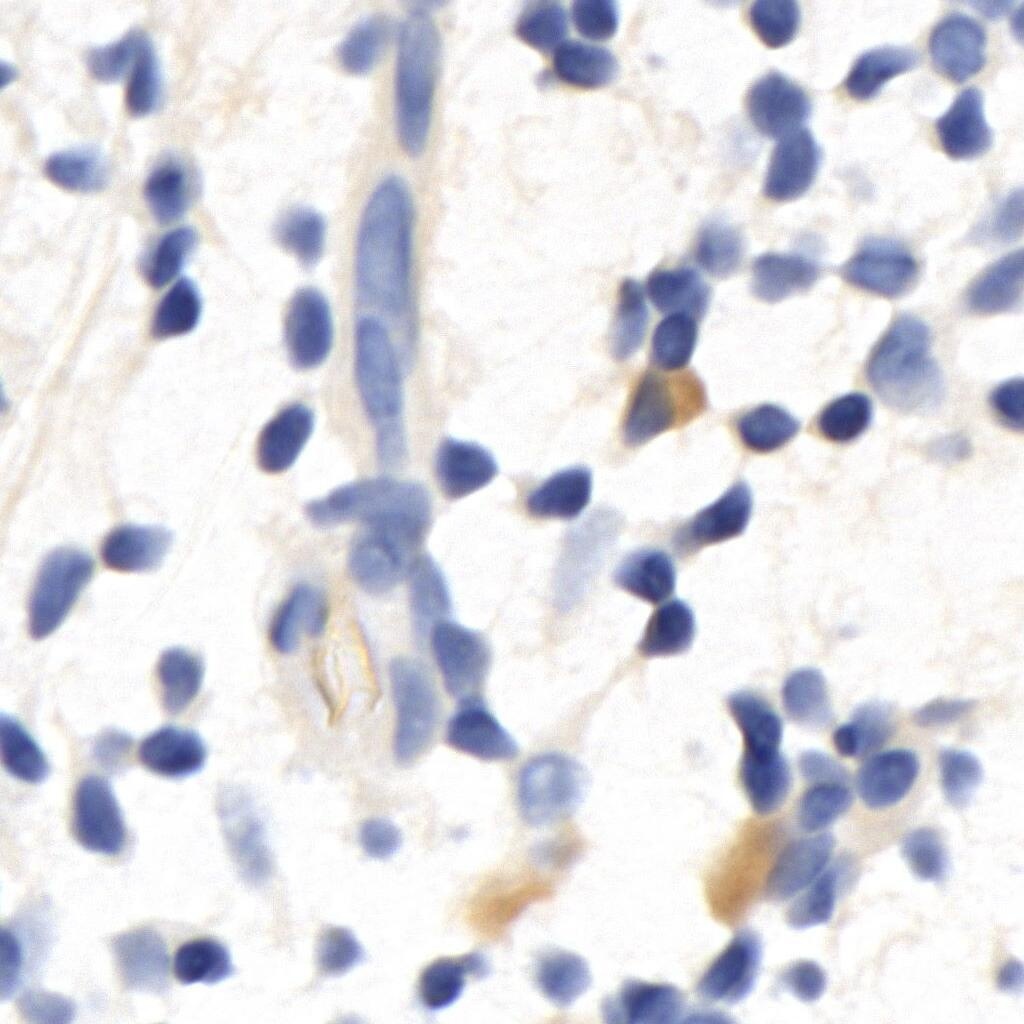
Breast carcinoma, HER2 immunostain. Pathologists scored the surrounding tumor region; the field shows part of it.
{"region_her2_ihc_score": "0", "interpretation": "negative"}